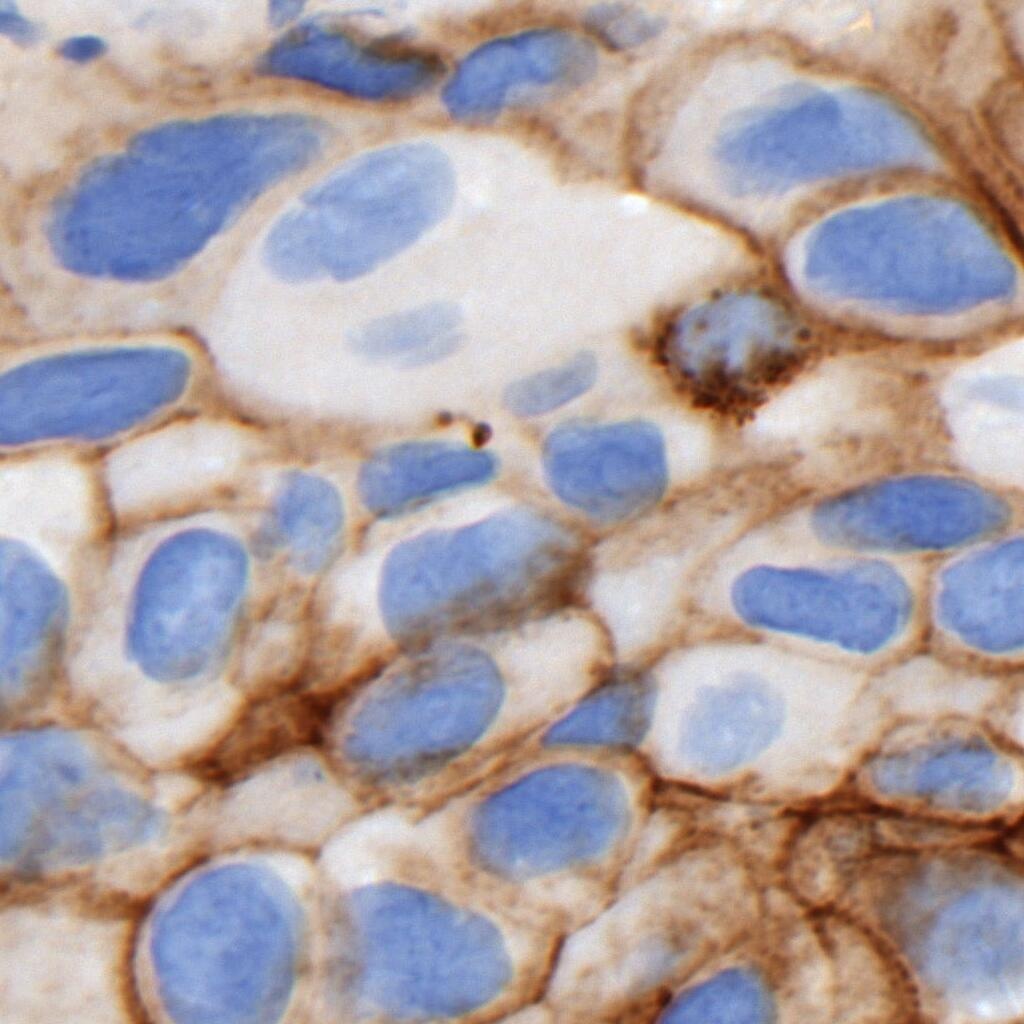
Breast cancer tissue stained for HER2.
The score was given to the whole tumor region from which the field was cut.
IHC score of the tumor region: 2+
Interpretation: equivocal